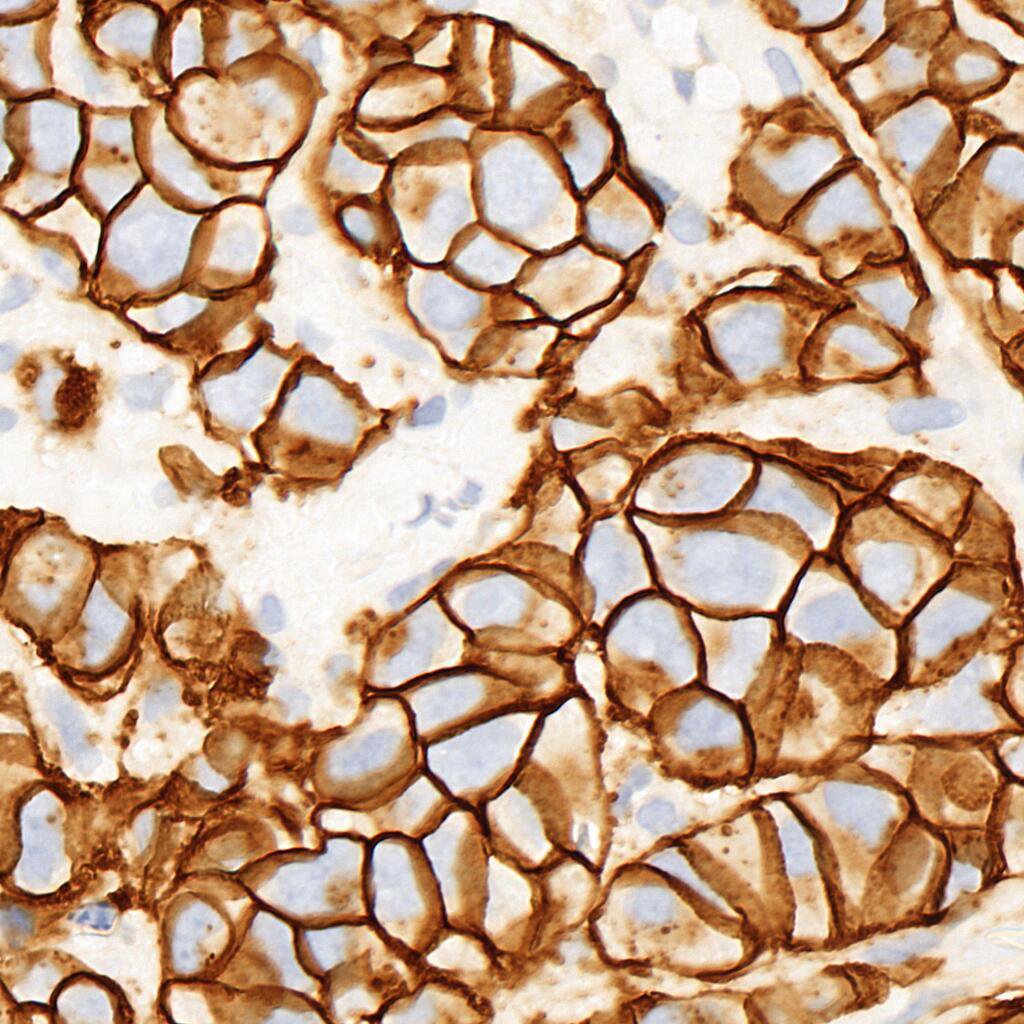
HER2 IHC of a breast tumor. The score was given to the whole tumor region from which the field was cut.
{"region_her2_score": "3+", "interpretation": "positive"}